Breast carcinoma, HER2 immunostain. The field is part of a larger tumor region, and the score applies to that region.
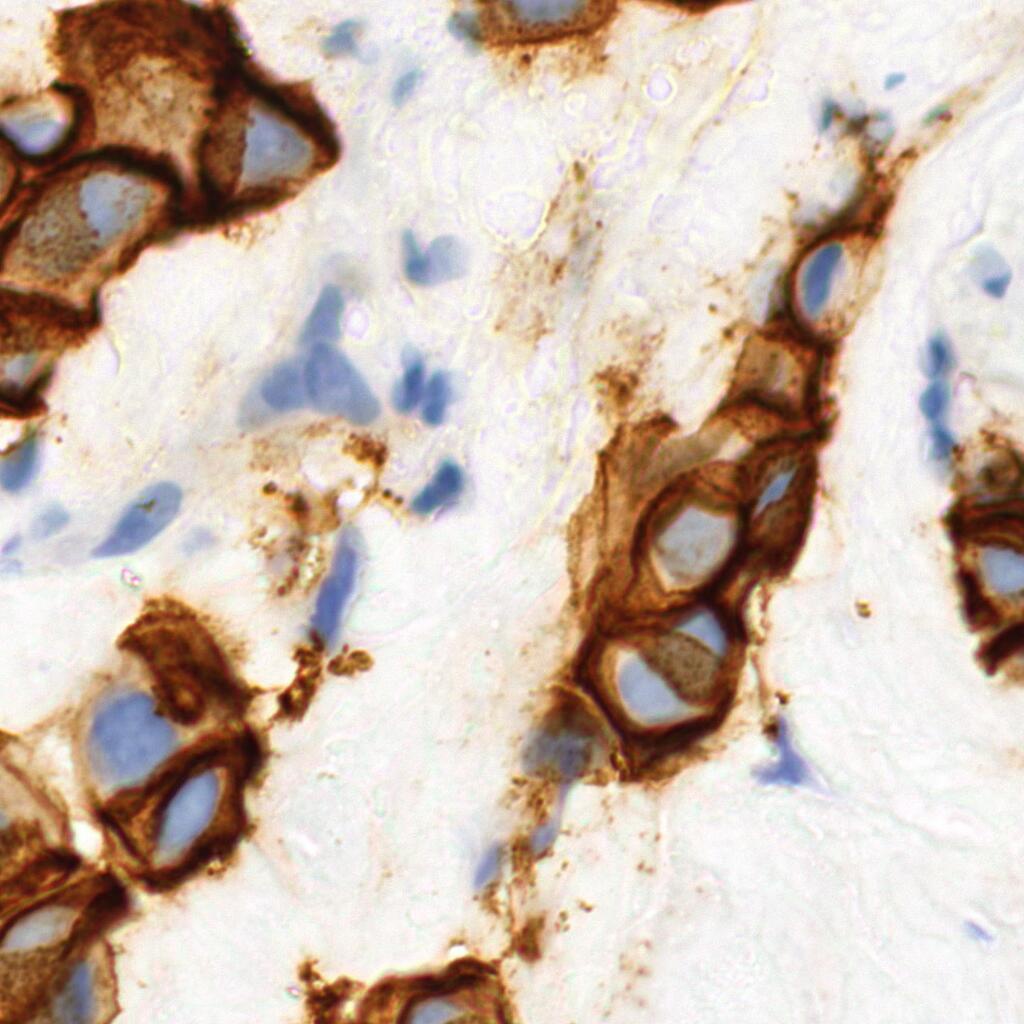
HER2 score of the region: 3+ (positive).